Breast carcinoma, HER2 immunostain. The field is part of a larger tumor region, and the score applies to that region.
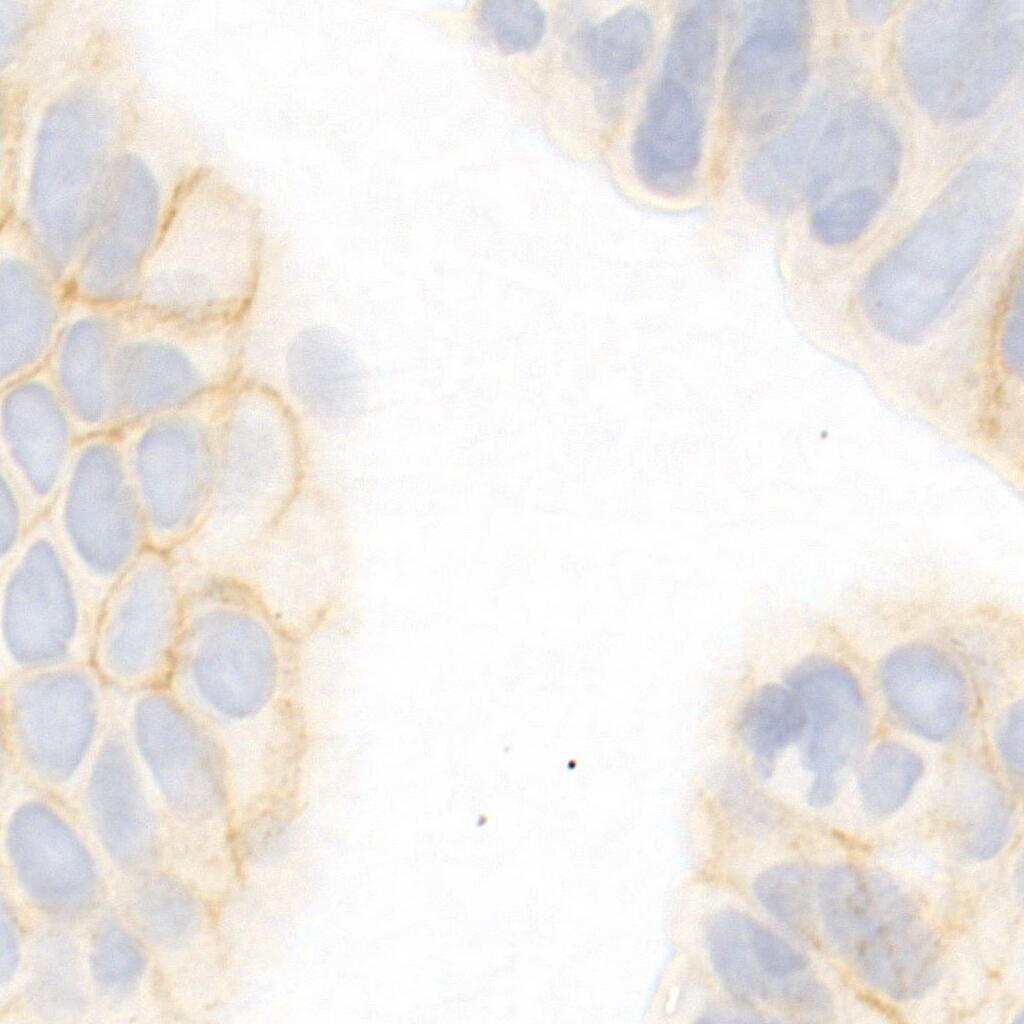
IHC score of the tumor region: 1+
Interpretation: negative